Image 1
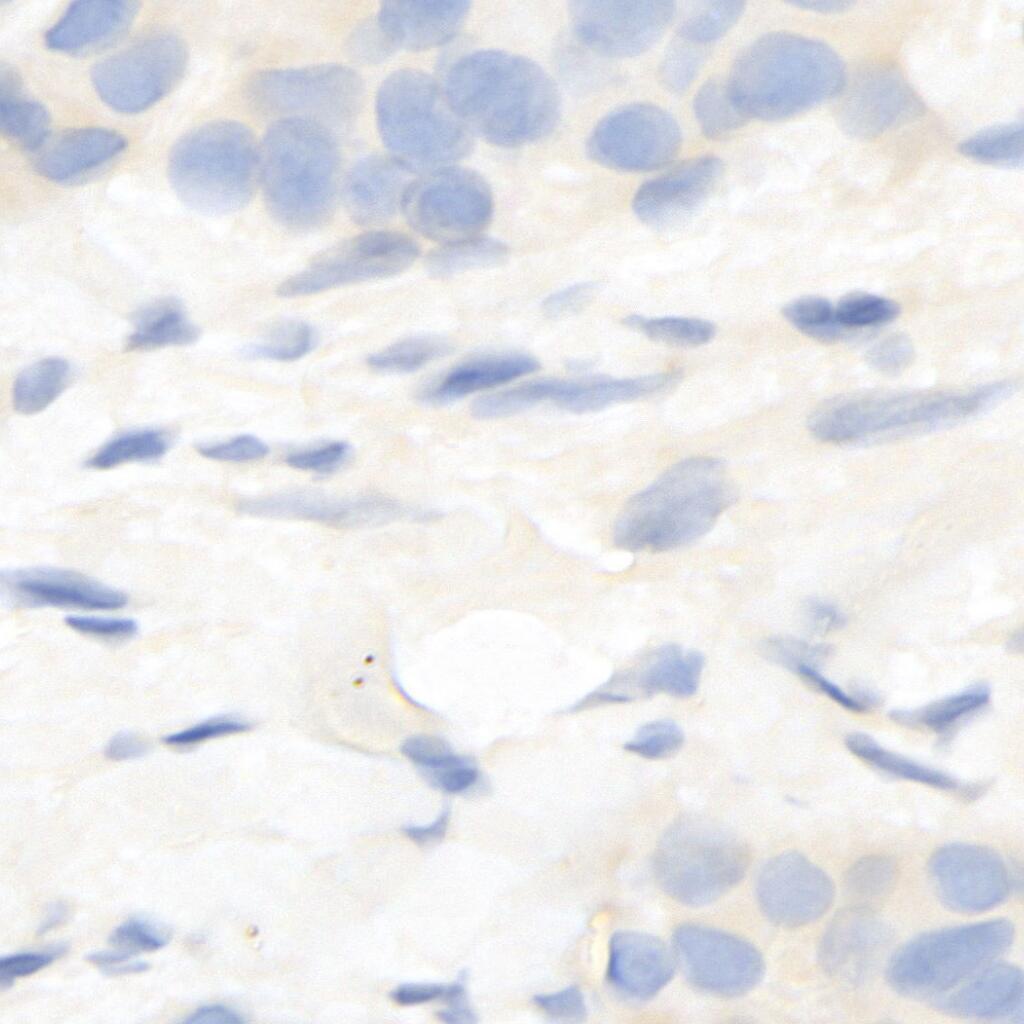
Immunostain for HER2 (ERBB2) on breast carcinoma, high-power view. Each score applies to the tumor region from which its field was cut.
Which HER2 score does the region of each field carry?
The region scores 0, which is negative. One field does not decide a patient's score, which is read over all tumor cells in the specimen.
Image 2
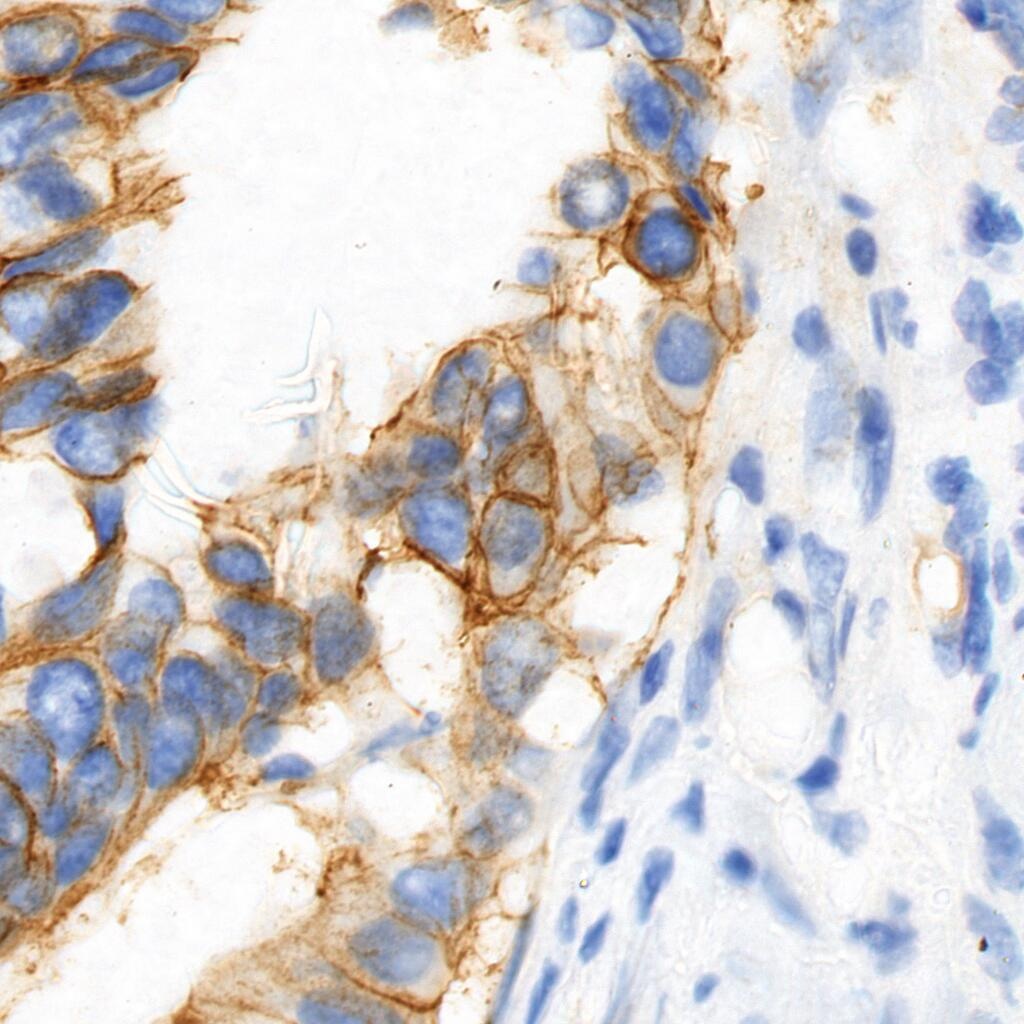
The region scores 2+, which is equivocal.